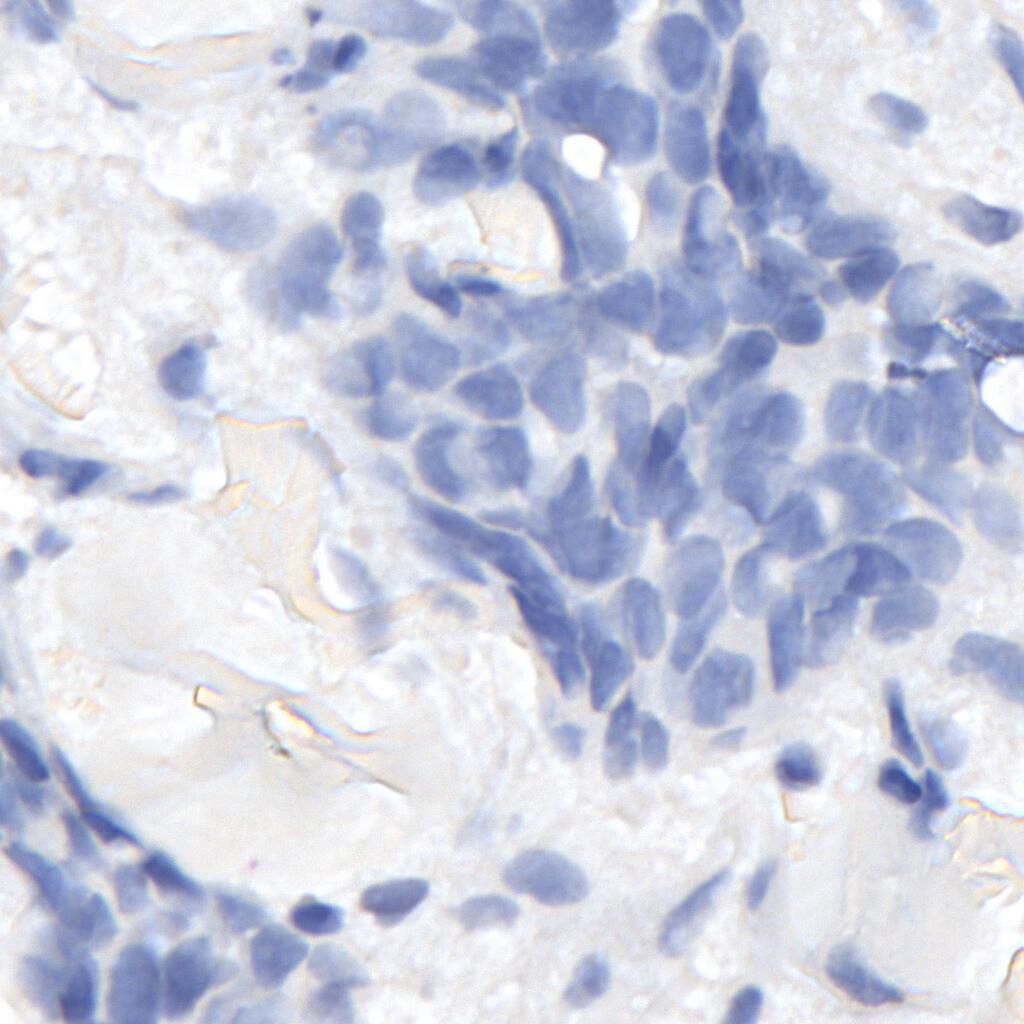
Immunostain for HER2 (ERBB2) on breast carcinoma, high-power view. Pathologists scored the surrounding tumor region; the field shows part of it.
Region's HER2 IHC score: 0
Interpretation: negative